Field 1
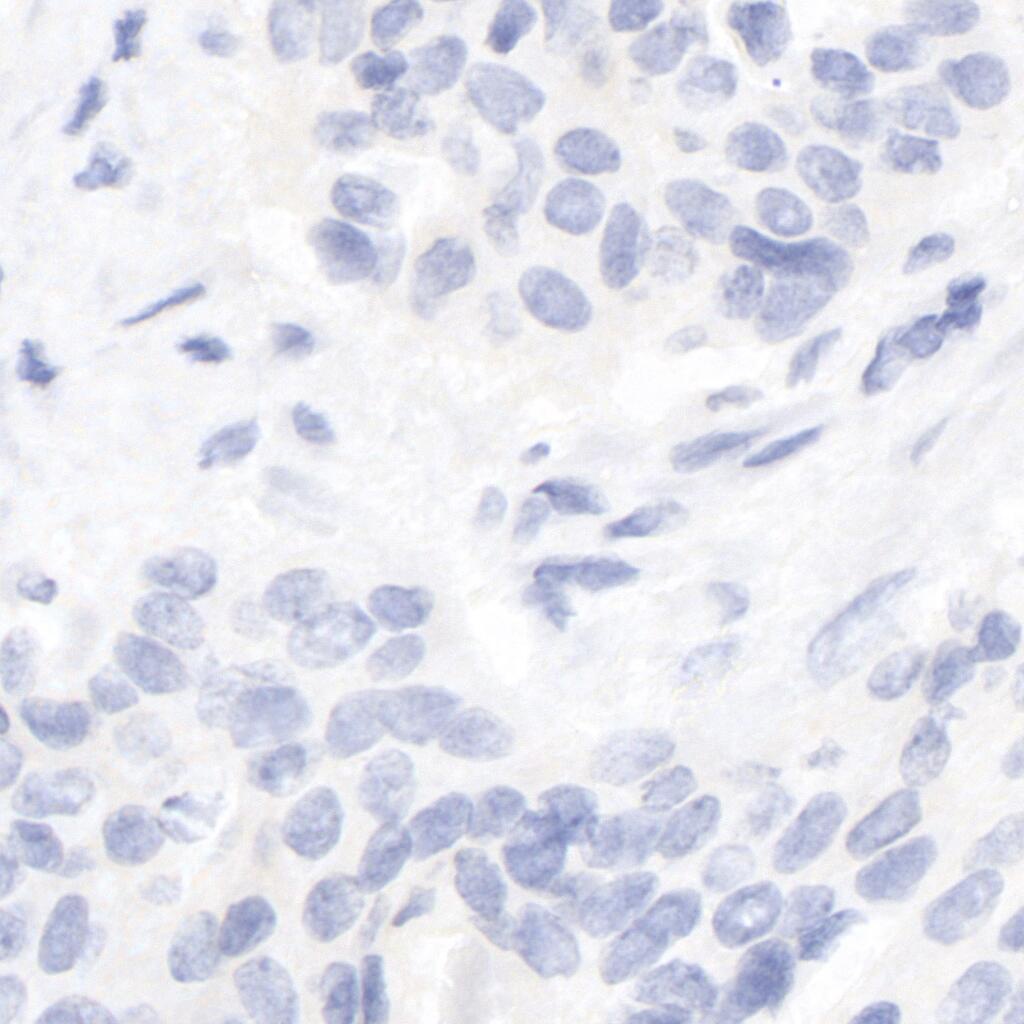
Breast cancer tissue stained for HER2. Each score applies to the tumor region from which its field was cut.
The region is negative for HER2 by immunohistochemistry (score 0).
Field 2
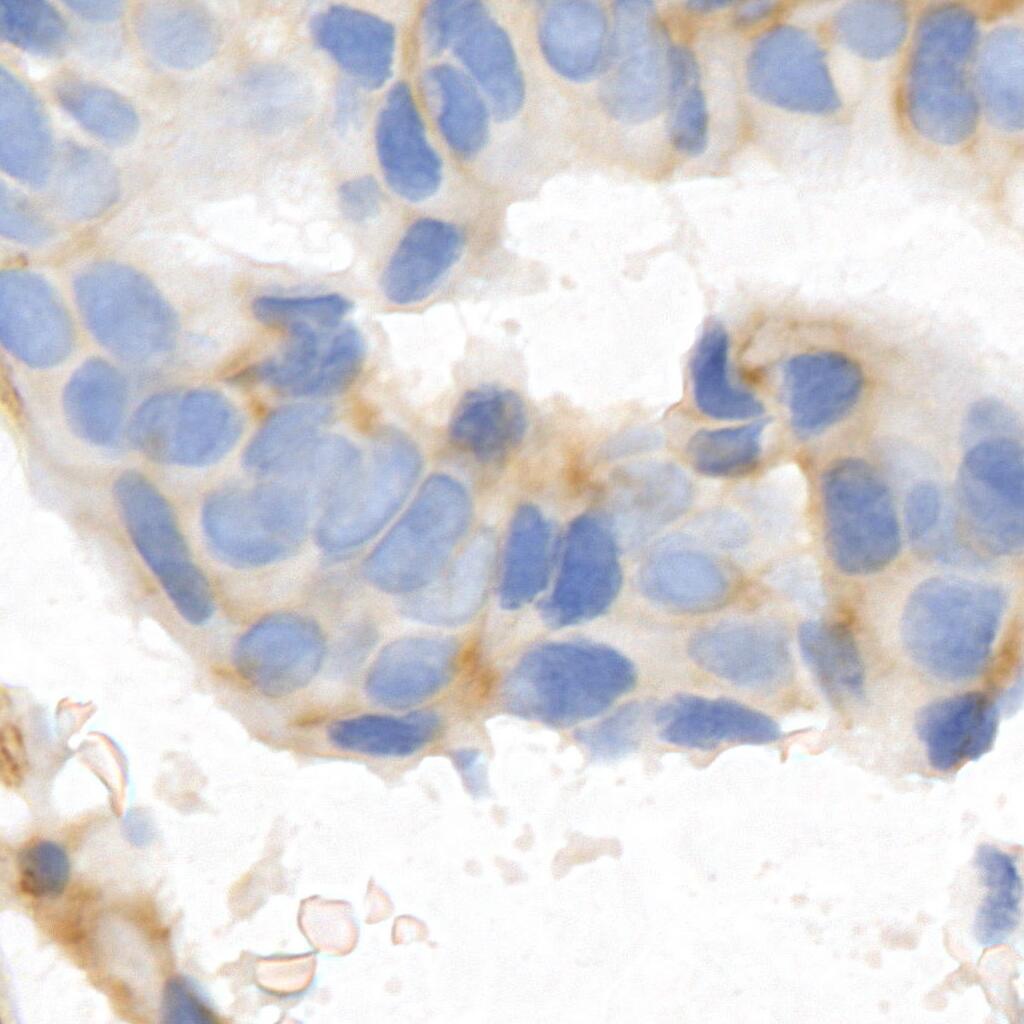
The region scores 1+, which is negative.